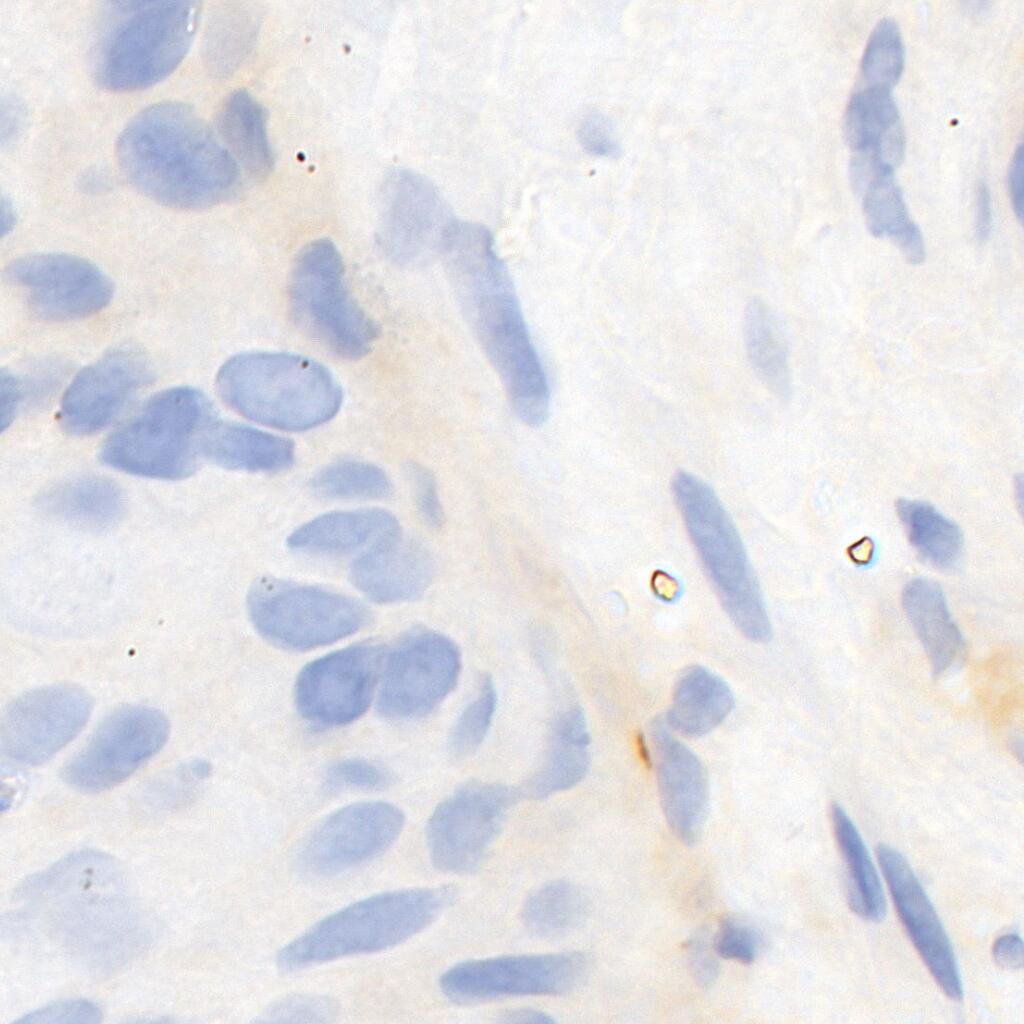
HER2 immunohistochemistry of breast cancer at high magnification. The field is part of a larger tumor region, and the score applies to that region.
IHC score of the tumor region: 0, negative.